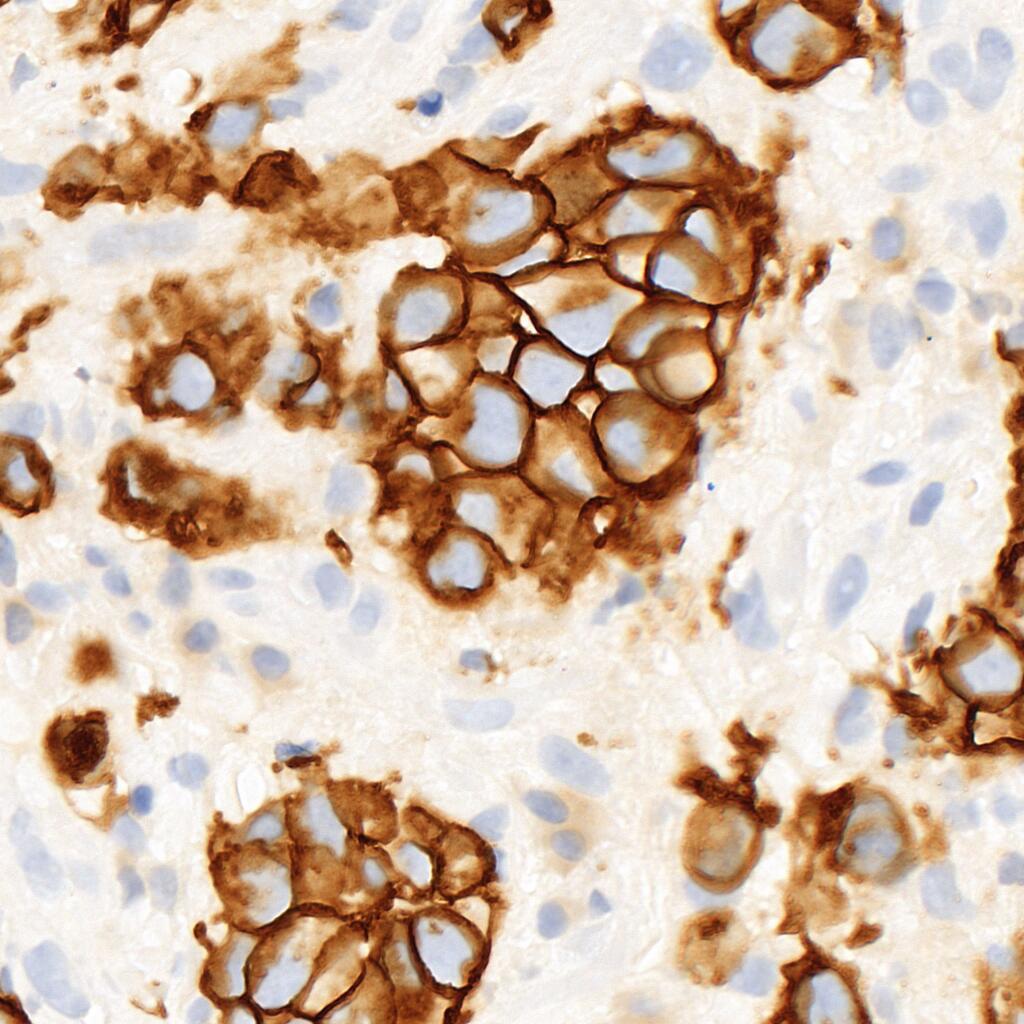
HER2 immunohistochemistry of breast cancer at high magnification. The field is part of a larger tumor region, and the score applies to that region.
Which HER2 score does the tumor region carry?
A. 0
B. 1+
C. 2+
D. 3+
D. 3+